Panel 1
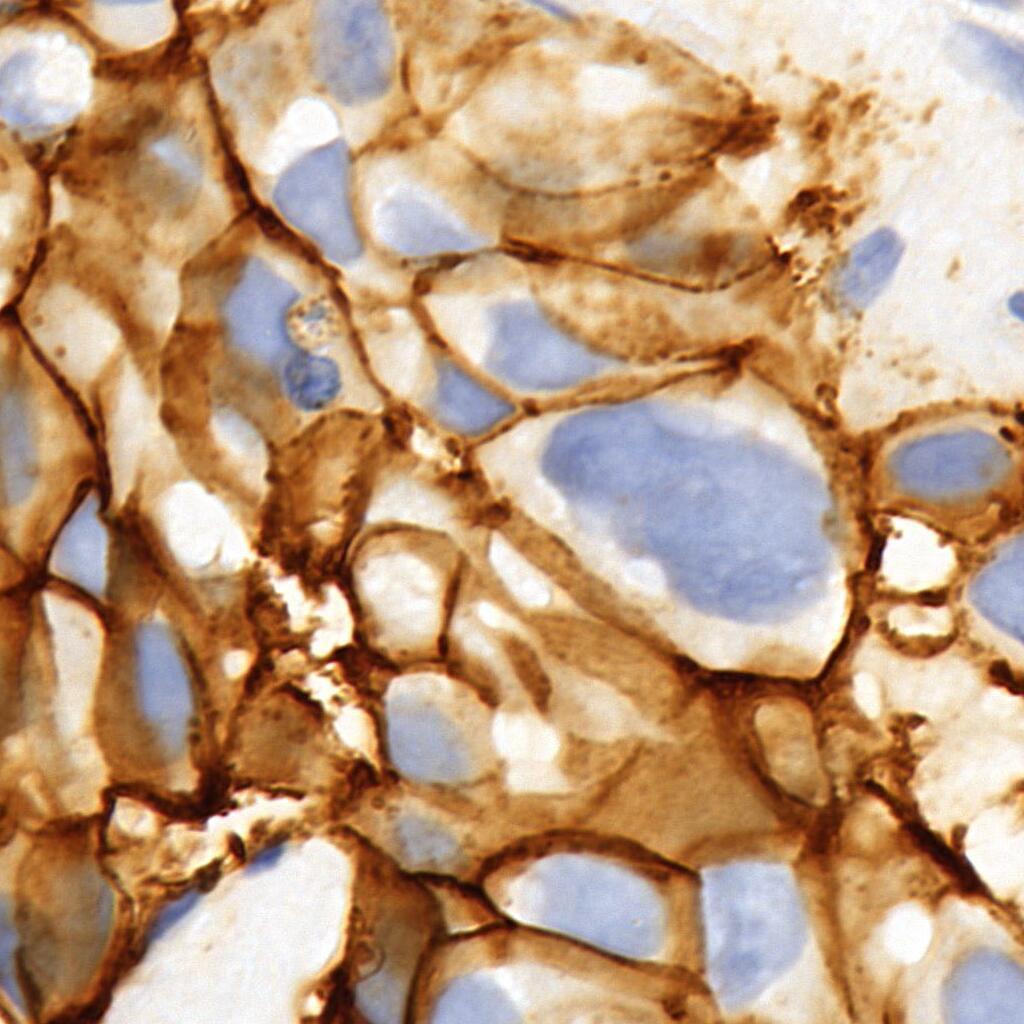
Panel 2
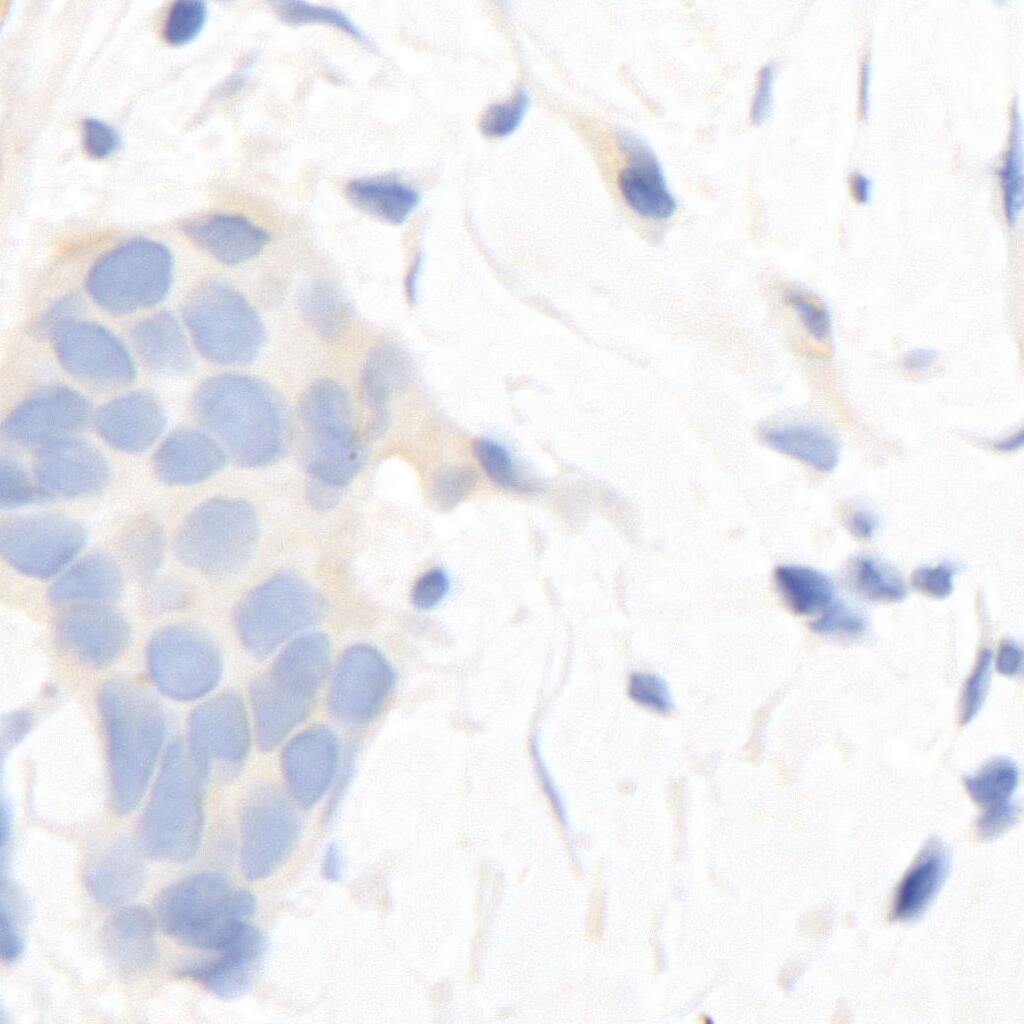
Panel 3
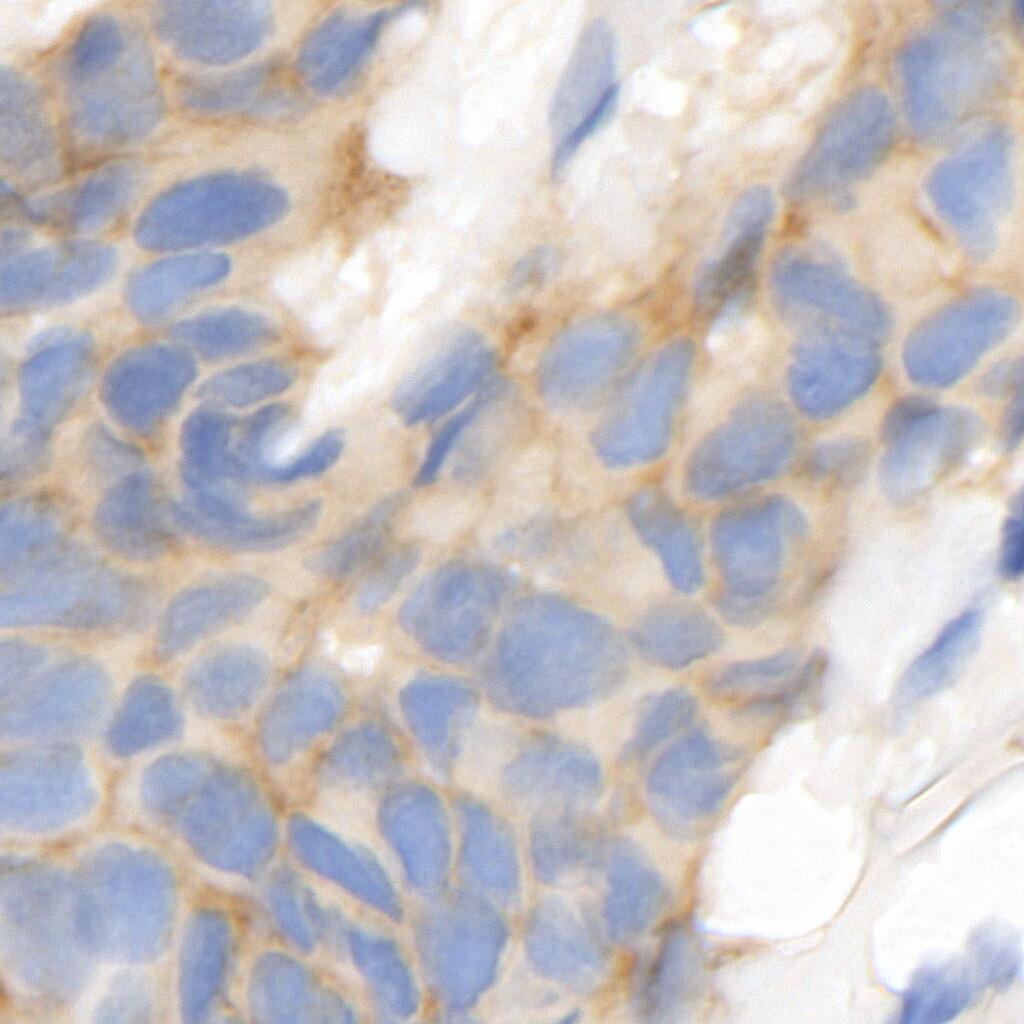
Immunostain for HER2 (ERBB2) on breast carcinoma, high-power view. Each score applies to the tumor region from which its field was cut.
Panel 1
Region's HER2 IHC score: 3+
Interpretation: positive
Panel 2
Region's HER2 IHC score: 0
Interpretation: negative
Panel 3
IHC score of the tumor region: 1+
Interpretation: negative